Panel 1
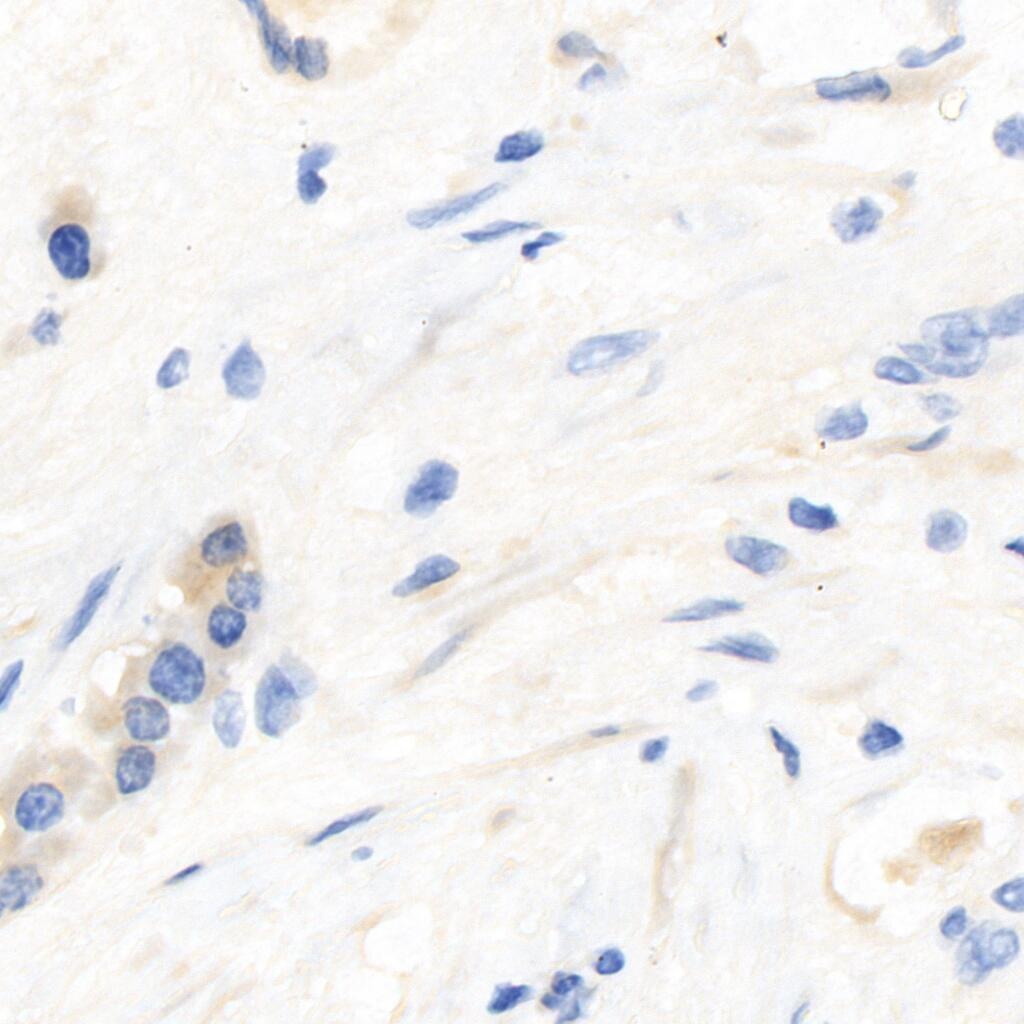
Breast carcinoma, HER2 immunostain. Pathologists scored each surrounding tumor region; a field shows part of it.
The region scores 0, which is negative.
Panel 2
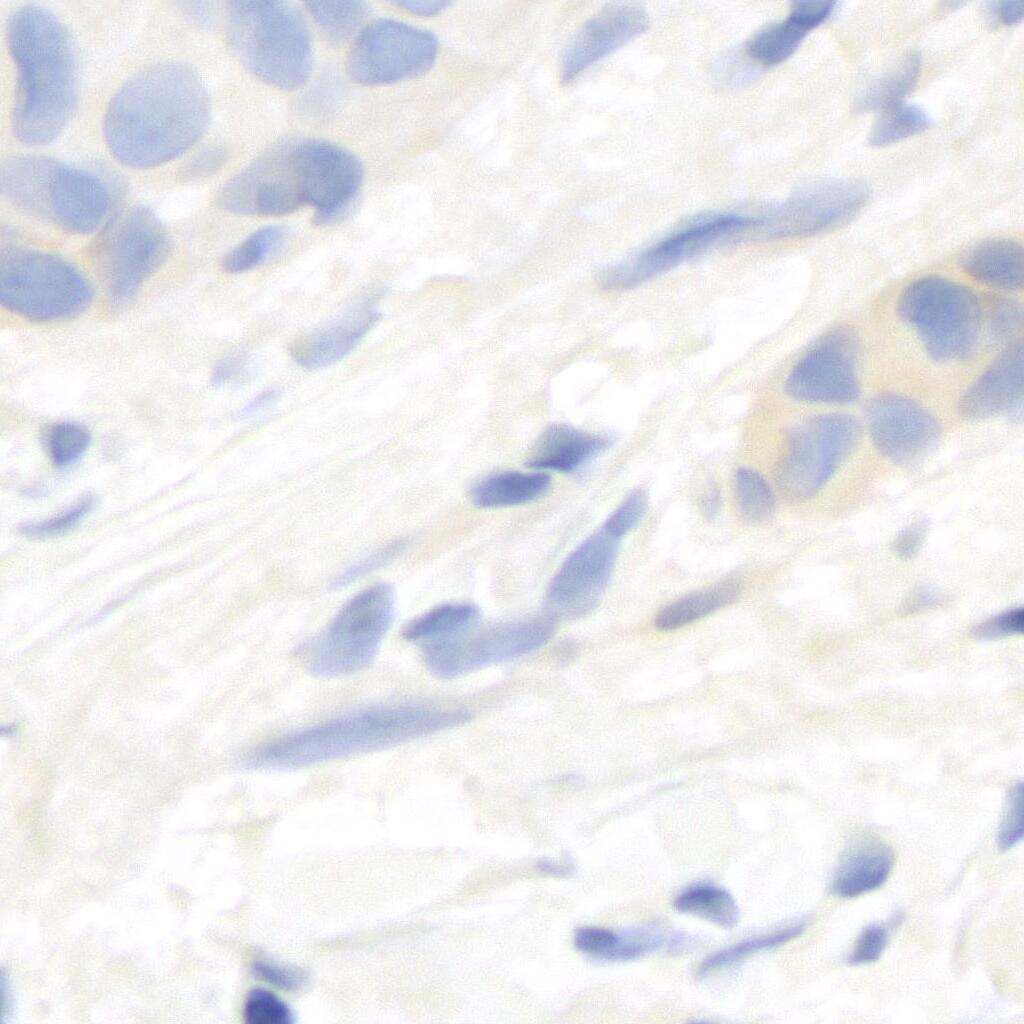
The region scores 0, which is negative.
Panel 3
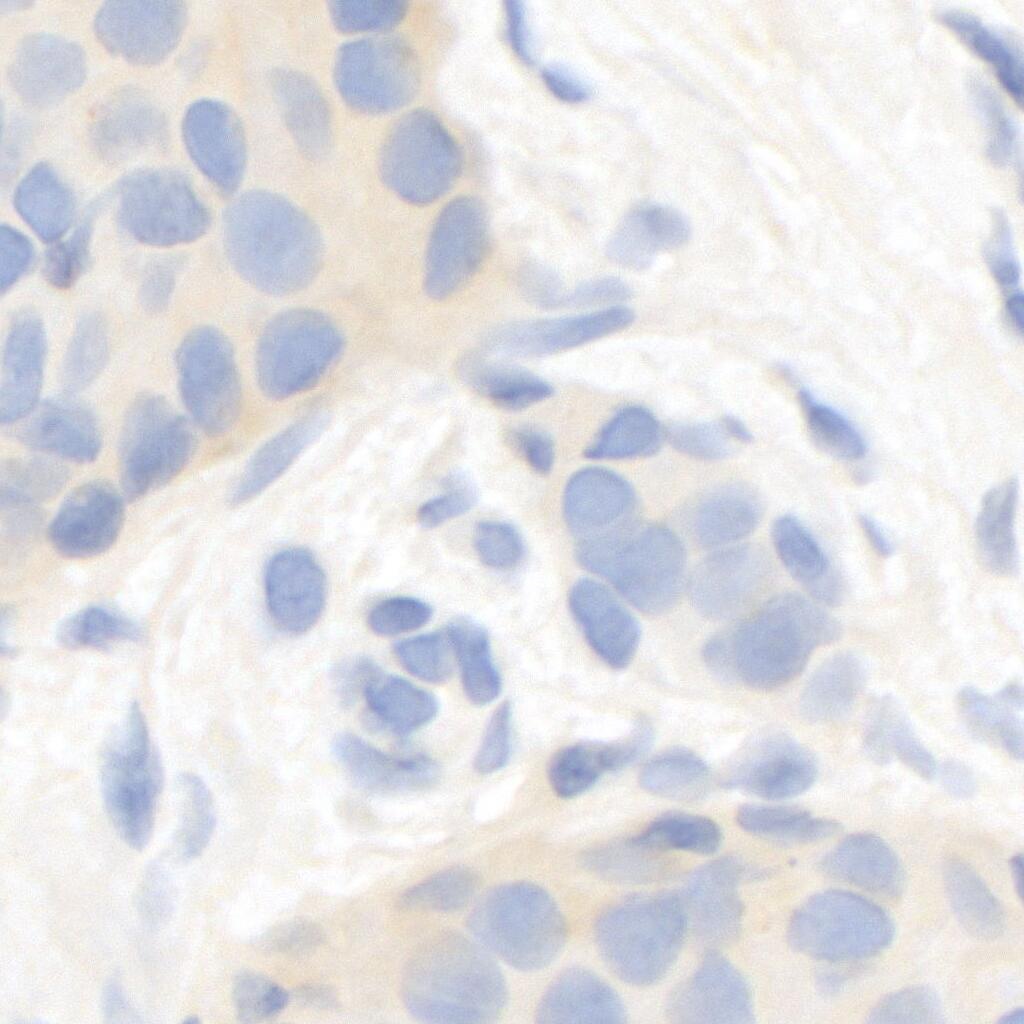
IHC score of the tumor region: 0 (negative).